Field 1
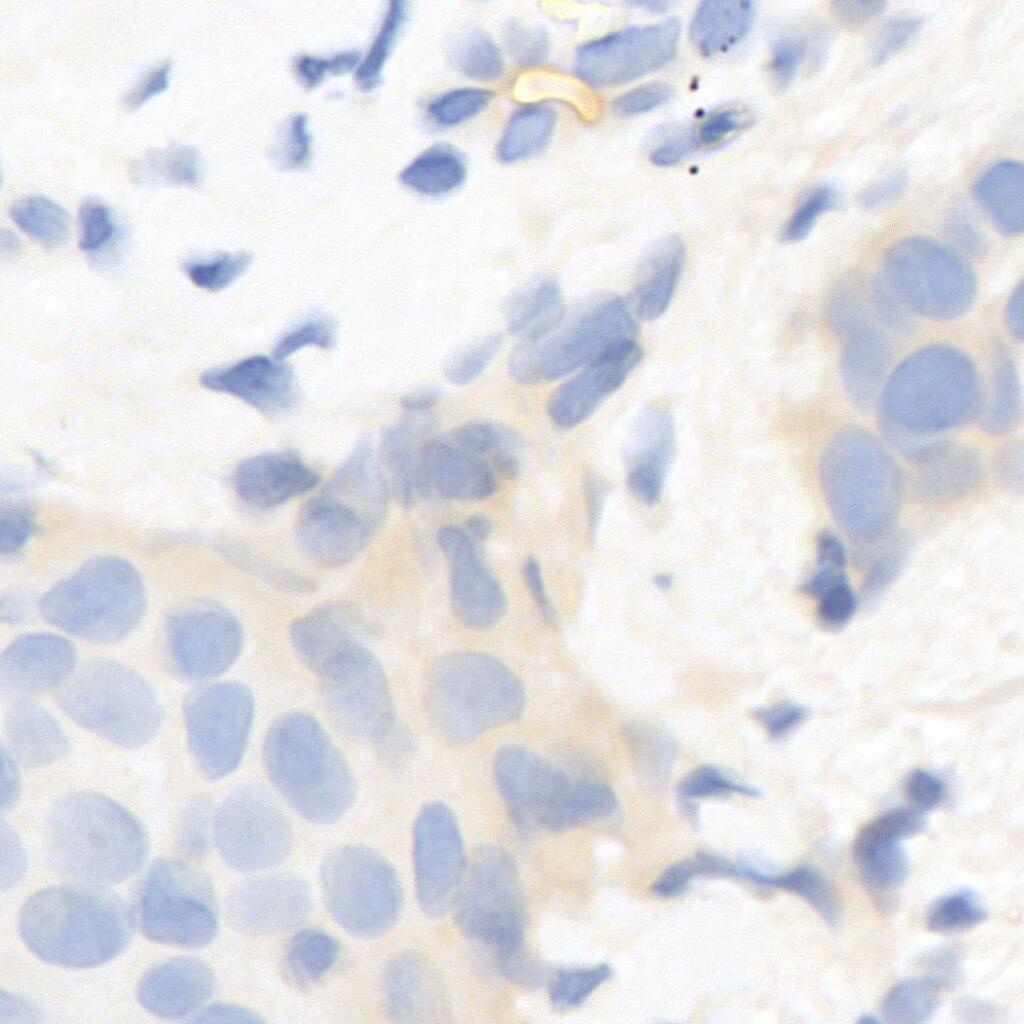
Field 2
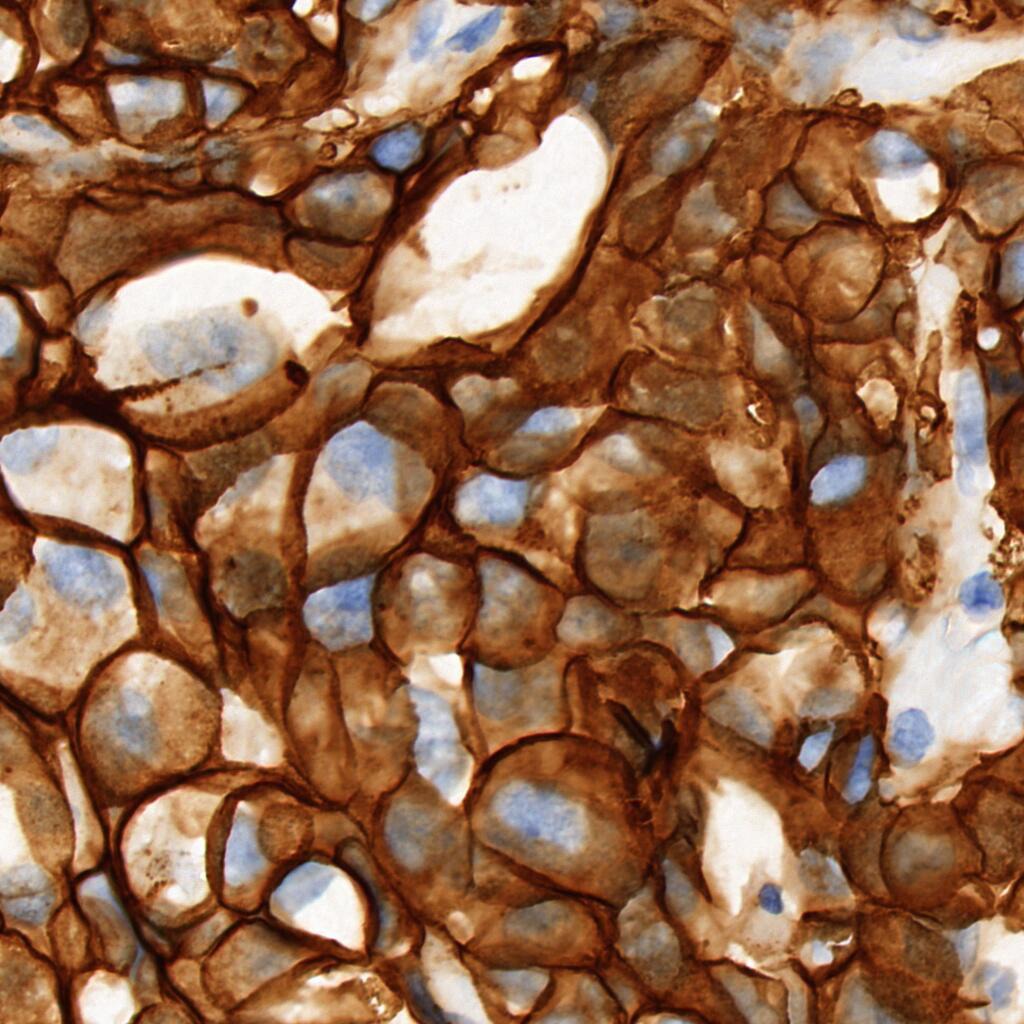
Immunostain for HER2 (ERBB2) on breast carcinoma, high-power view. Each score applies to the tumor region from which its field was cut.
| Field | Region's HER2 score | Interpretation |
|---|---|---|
| 1 | 0 | negative |
| 2 | 3+ | positive |